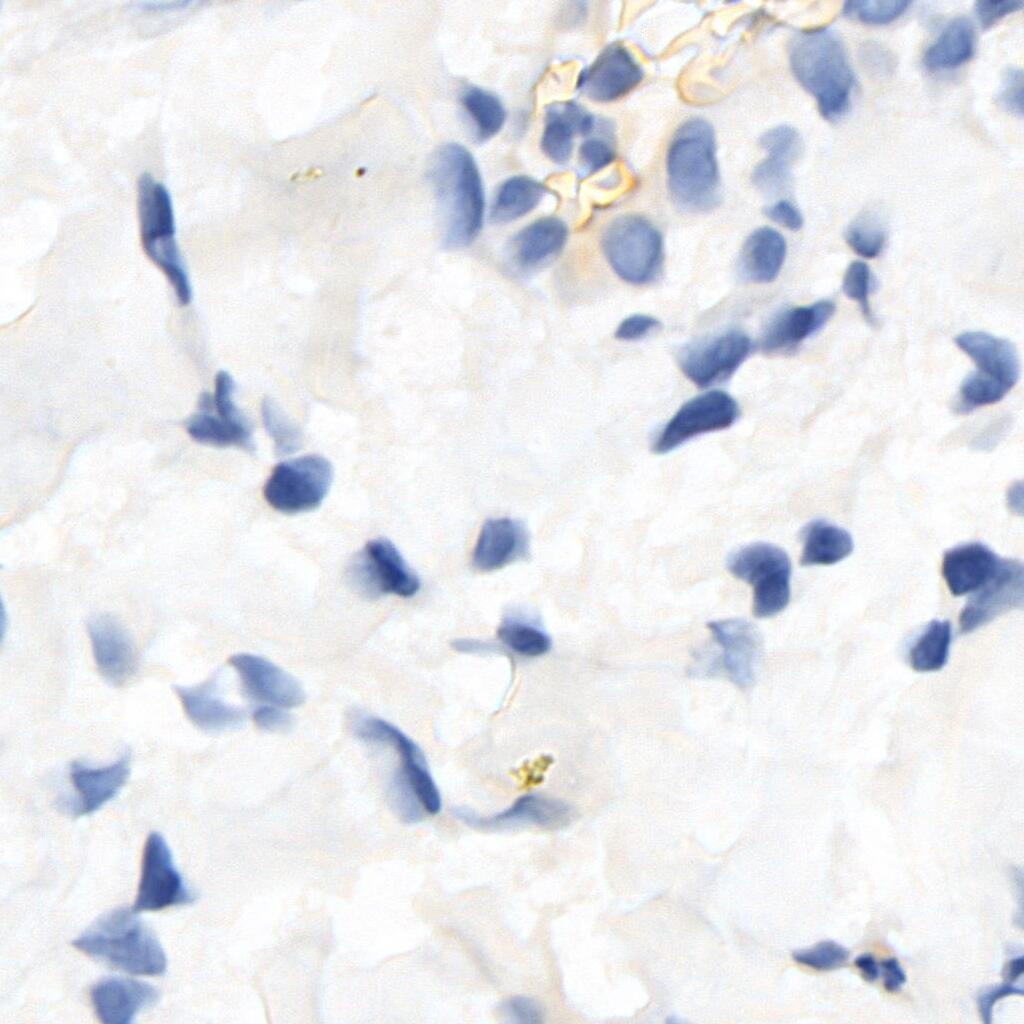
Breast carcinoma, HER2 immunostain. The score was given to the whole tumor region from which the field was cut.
Region's HER2 IHC score: 0 (negative).